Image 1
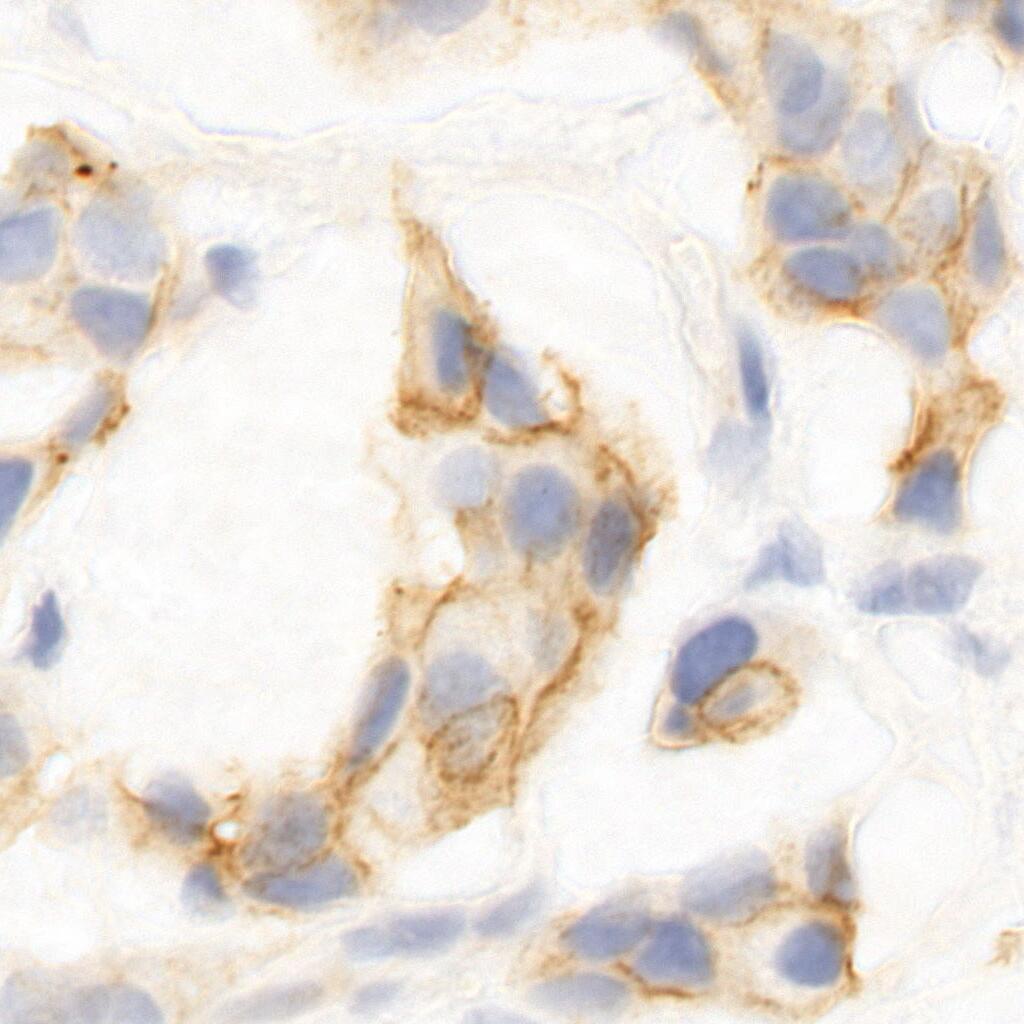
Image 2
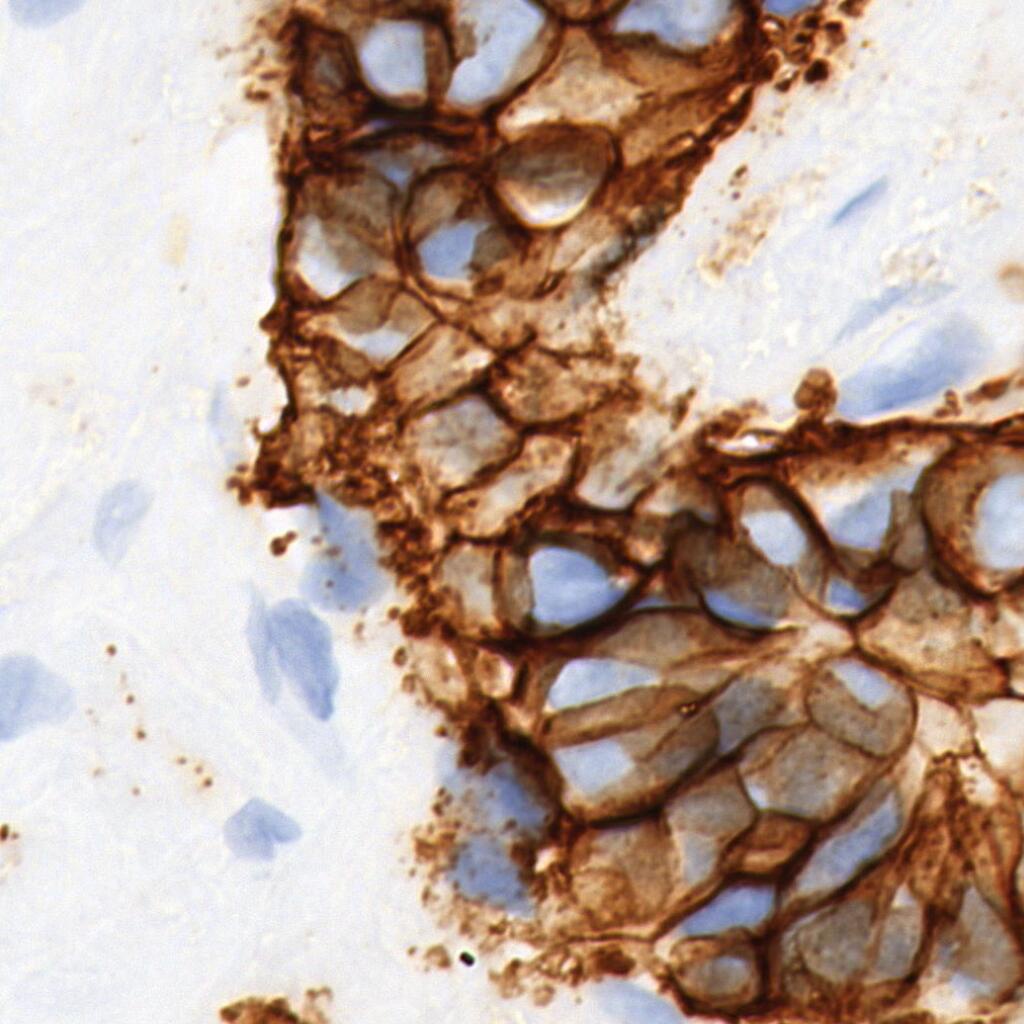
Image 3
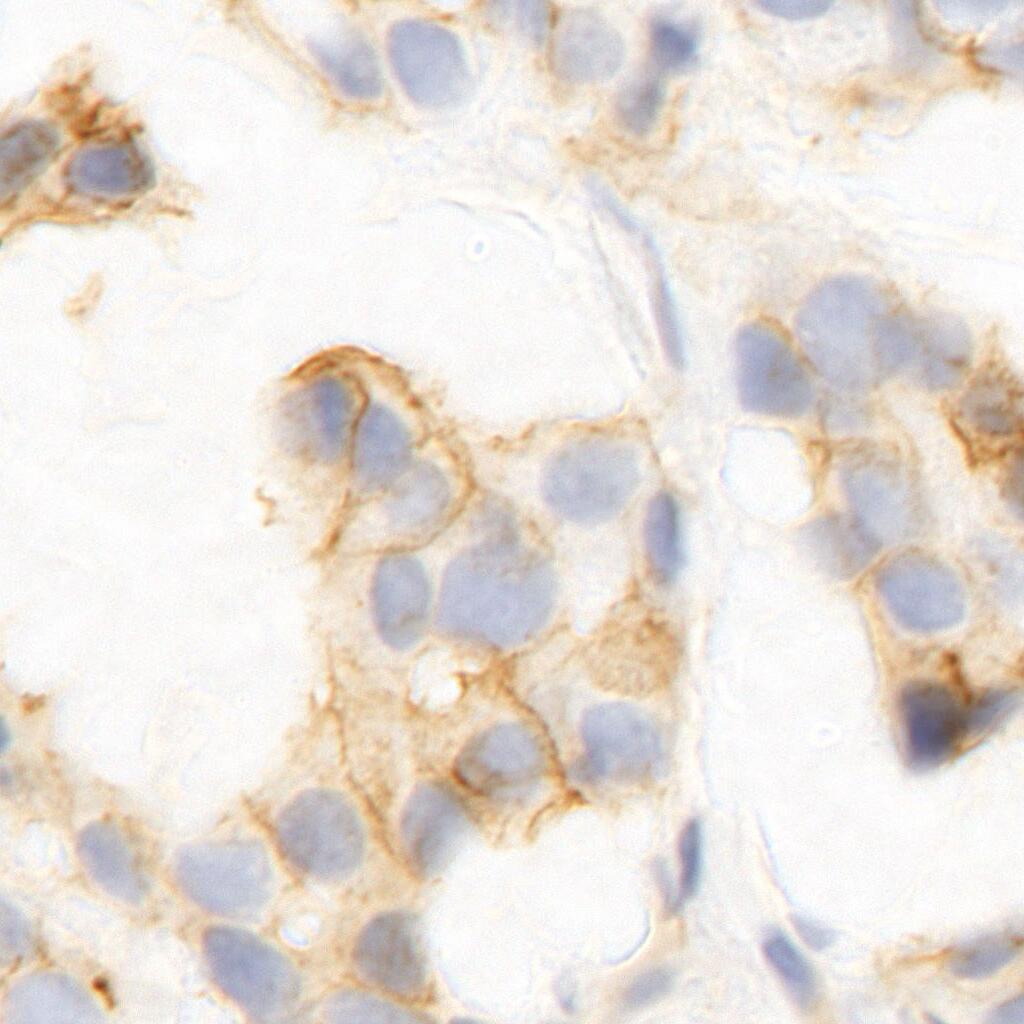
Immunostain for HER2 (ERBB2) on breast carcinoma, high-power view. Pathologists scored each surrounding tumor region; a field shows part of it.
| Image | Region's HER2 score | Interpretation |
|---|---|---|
| 1 | 1+ | negative |
| 2 | 3+ | positive |
| 3 | 1+ | negative |